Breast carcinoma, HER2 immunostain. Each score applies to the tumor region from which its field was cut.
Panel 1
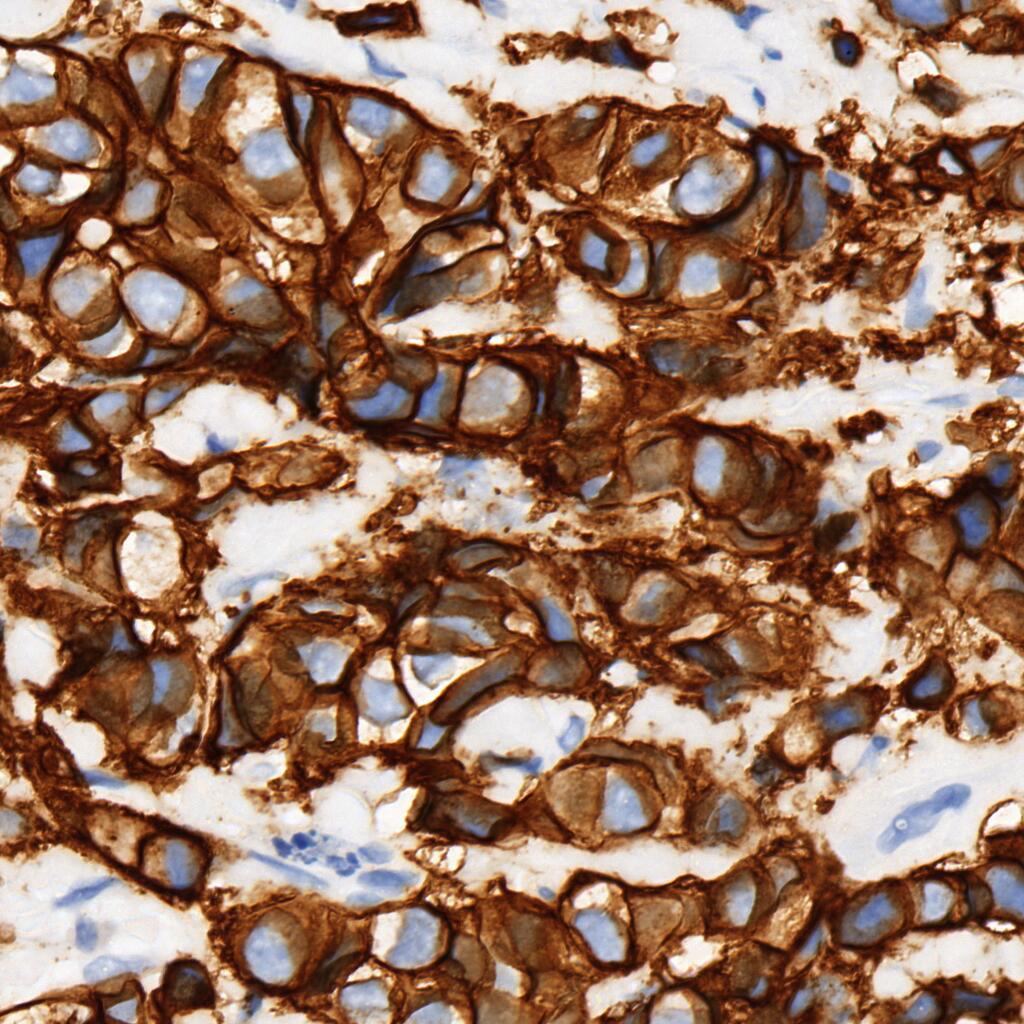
The region is positive for HER2 by immunohistochemistry (score 3+).
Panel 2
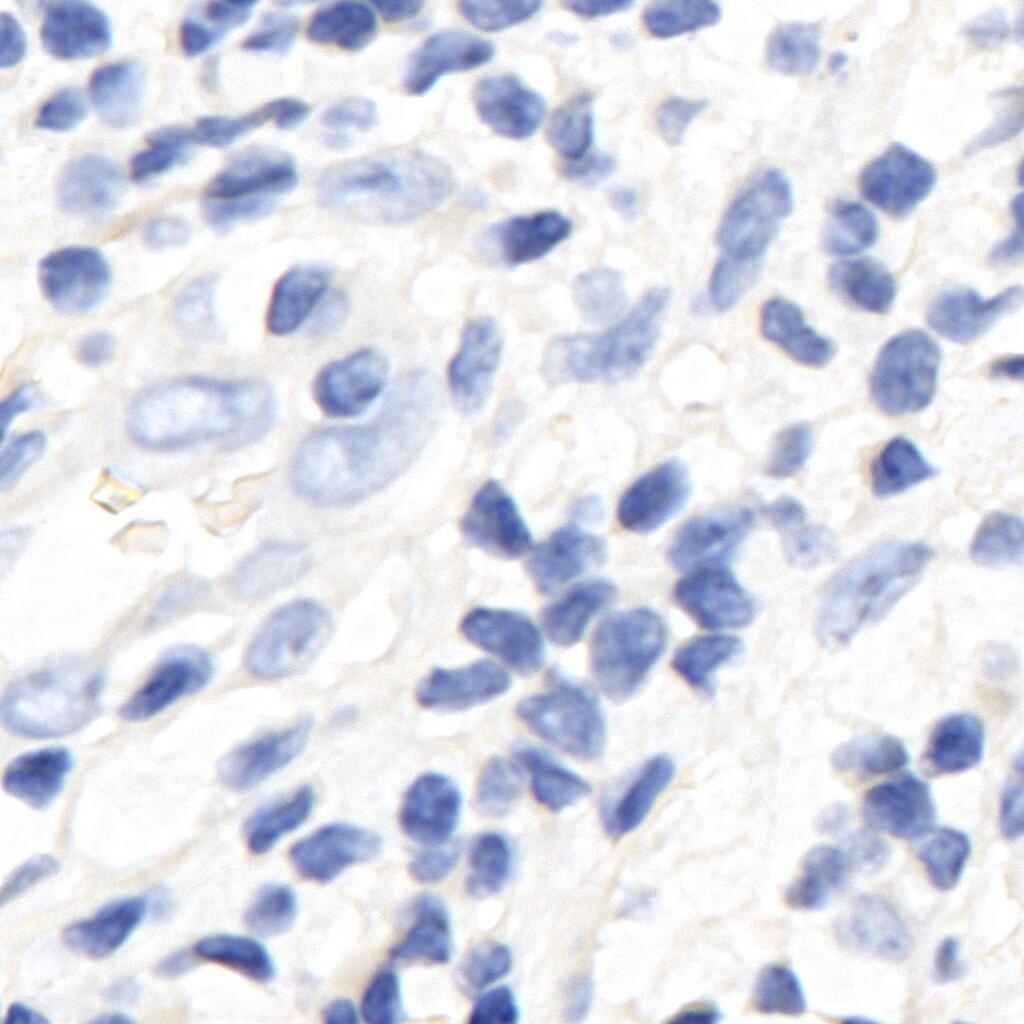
IHC score of the tumor region: 0, negative.
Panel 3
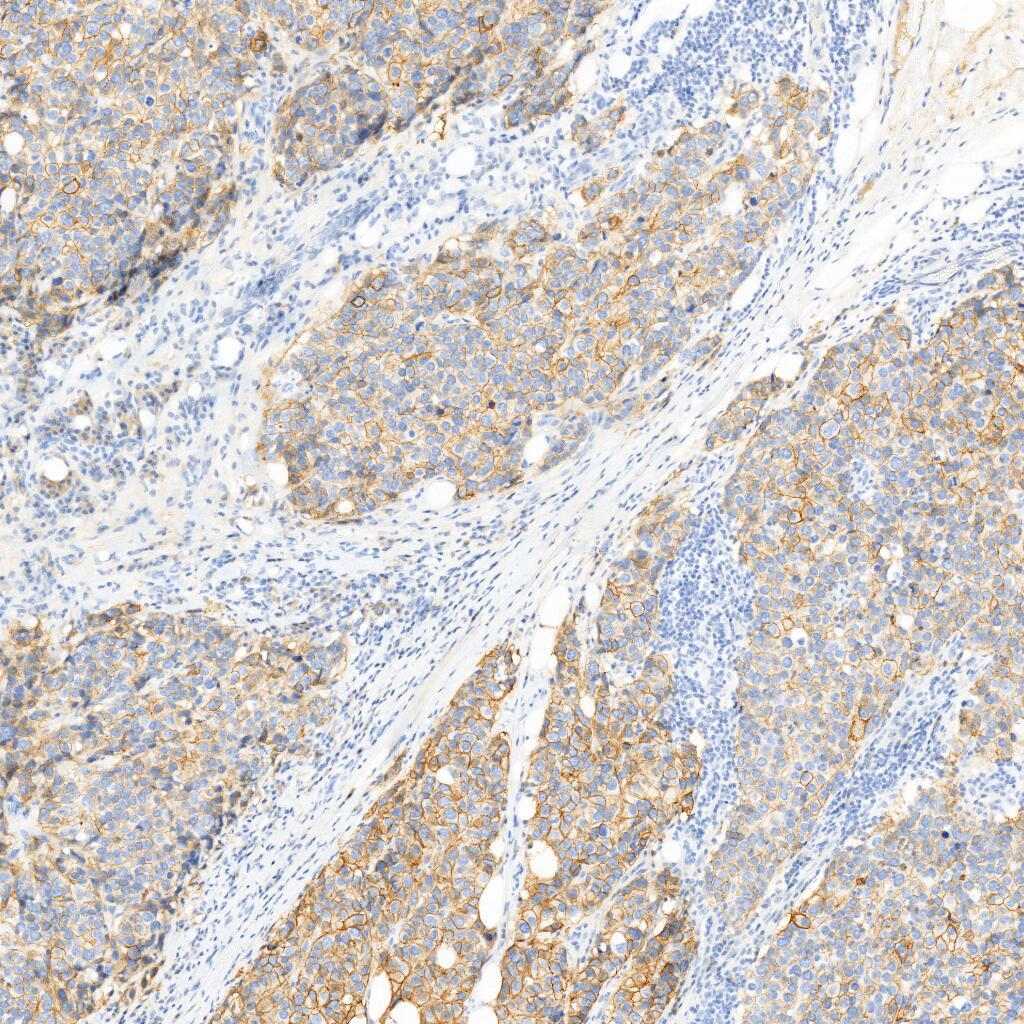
HER2 score of the region: 2+, equivocal.